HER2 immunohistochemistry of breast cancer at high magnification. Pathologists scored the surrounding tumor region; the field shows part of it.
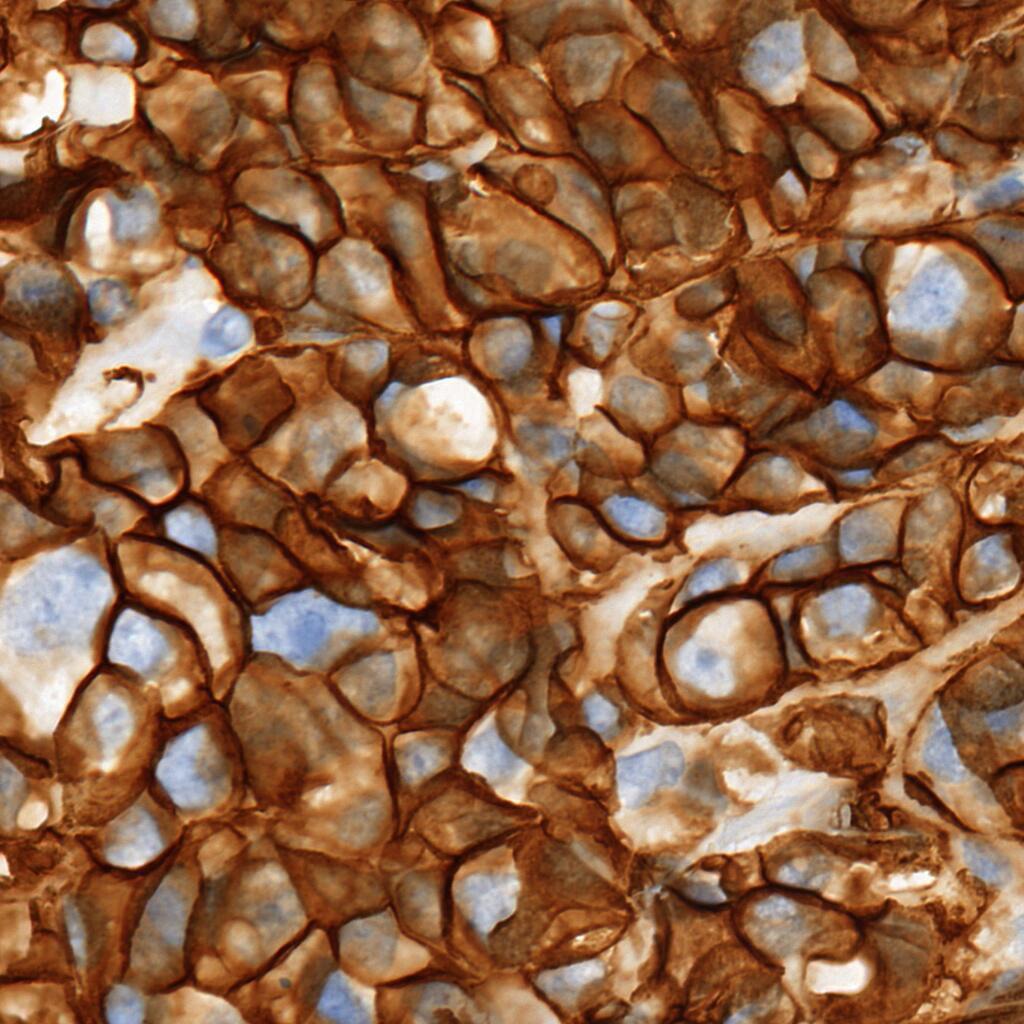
The region scores 3+, a score defined as strong, complete circumferential membrane staining in more than 10% of tumor cells. The result is positive.